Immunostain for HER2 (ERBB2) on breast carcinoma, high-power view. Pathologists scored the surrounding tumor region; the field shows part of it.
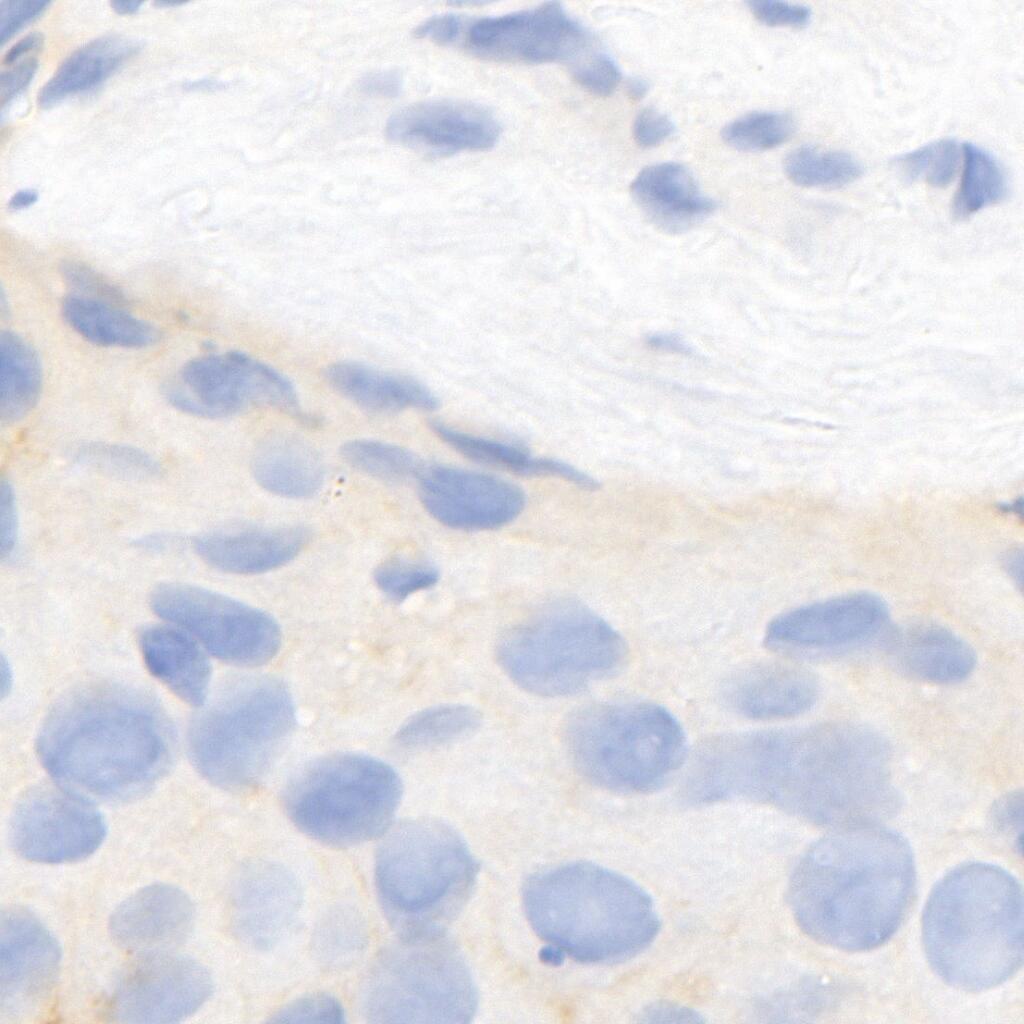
Region's HER2 IHC score: 0
Interpretation: negative